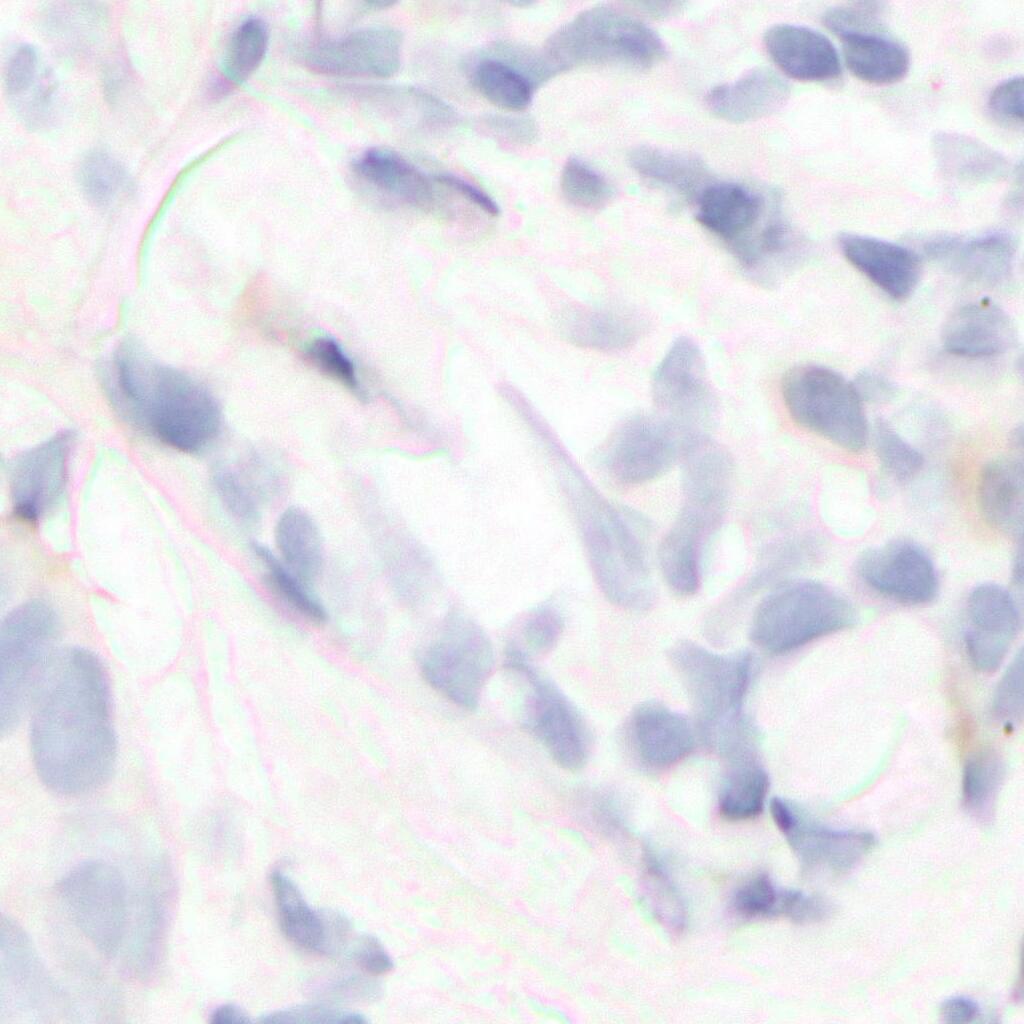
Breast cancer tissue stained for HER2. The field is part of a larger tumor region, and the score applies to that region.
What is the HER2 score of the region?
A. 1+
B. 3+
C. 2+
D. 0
D. 0